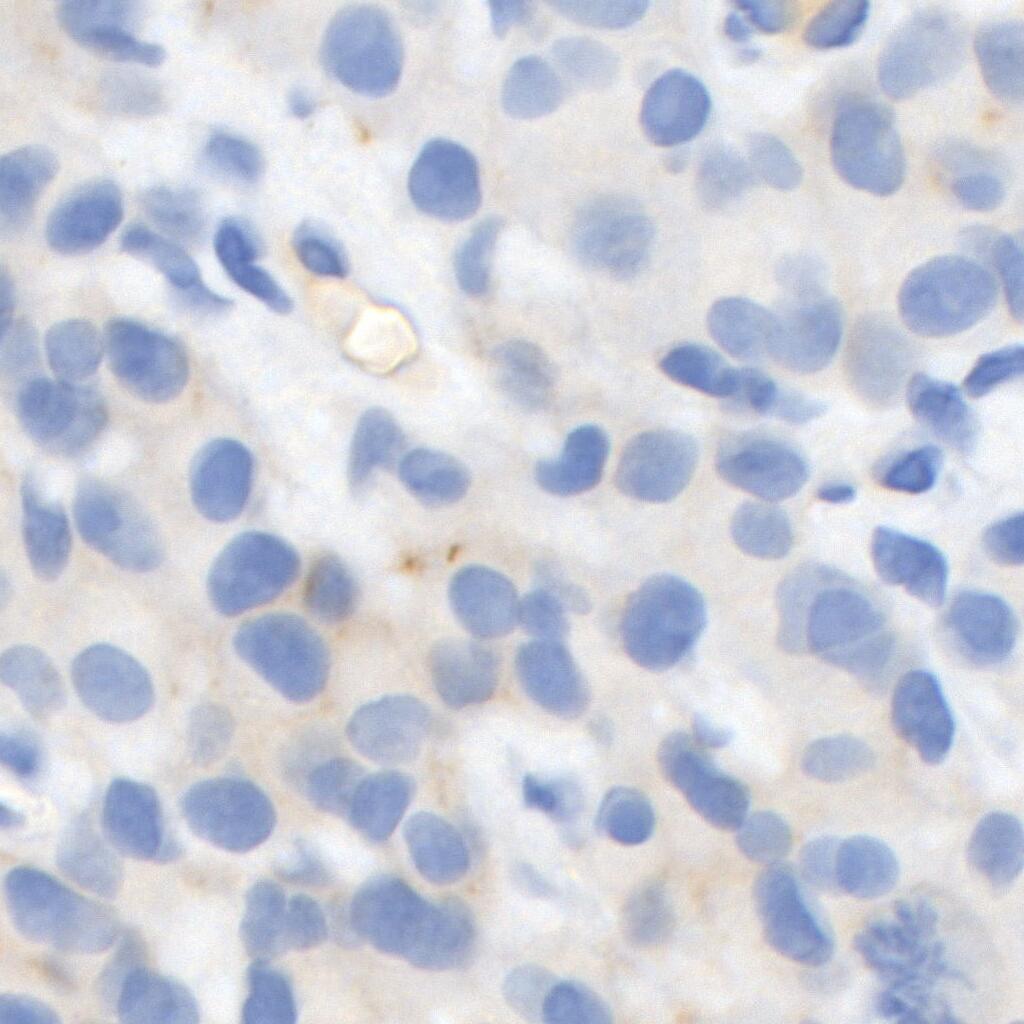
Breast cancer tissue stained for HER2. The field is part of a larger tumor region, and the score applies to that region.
{"region_her2_ihc_score": "0", "interpretation": "negative"}